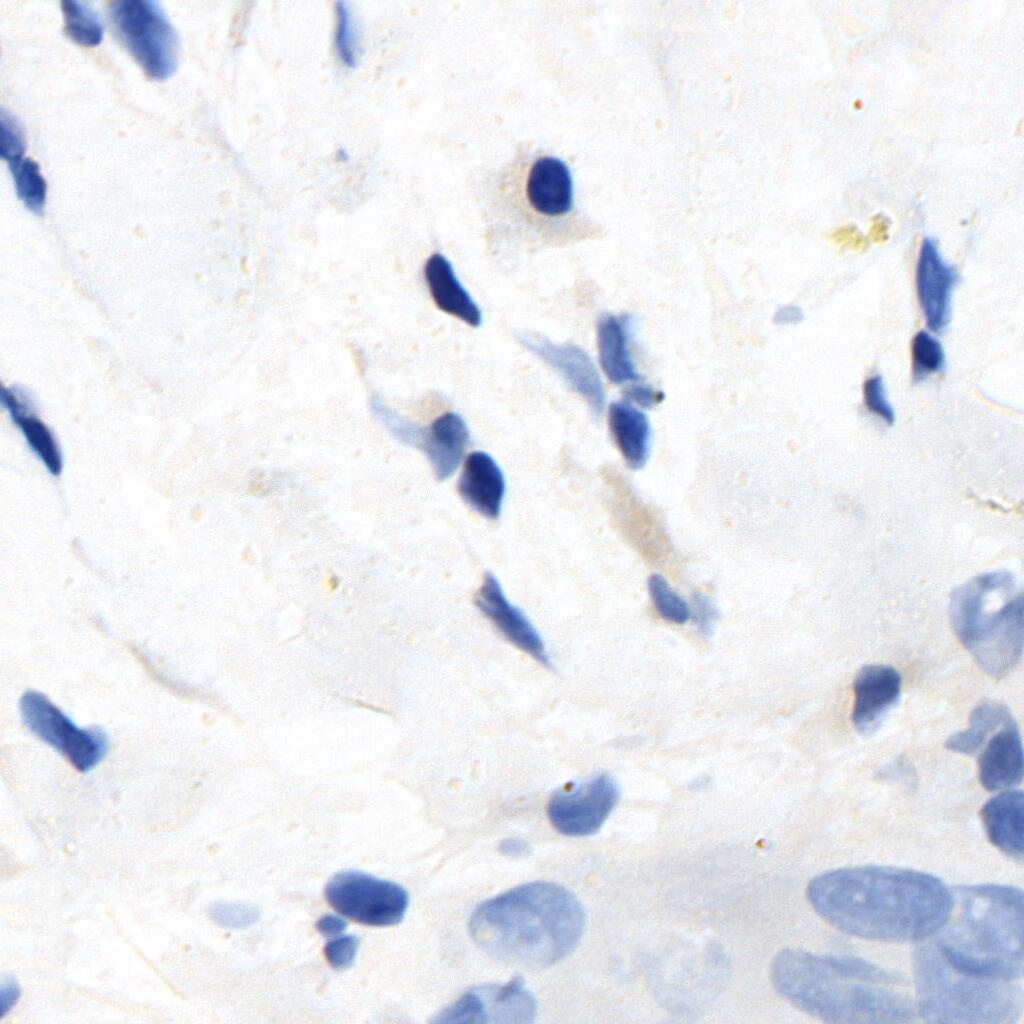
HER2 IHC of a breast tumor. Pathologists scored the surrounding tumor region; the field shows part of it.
{"region_her2_ihc_score": "0", "interpretation": "negative"}